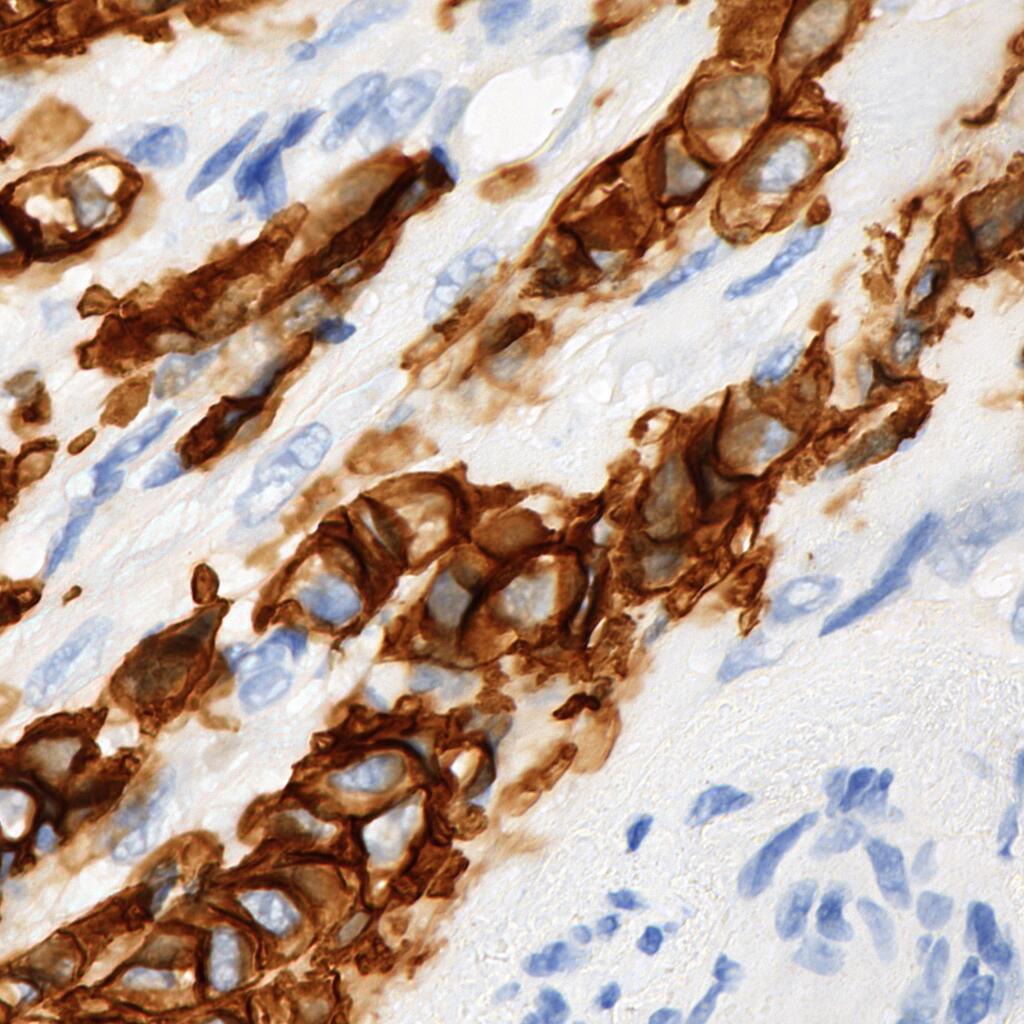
HER2 IHC of a breast tumor.
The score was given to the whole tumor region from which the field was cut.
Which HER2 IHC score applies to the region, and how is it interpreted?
The region is positive for HER2 by immunohistochemistry (score 3+).